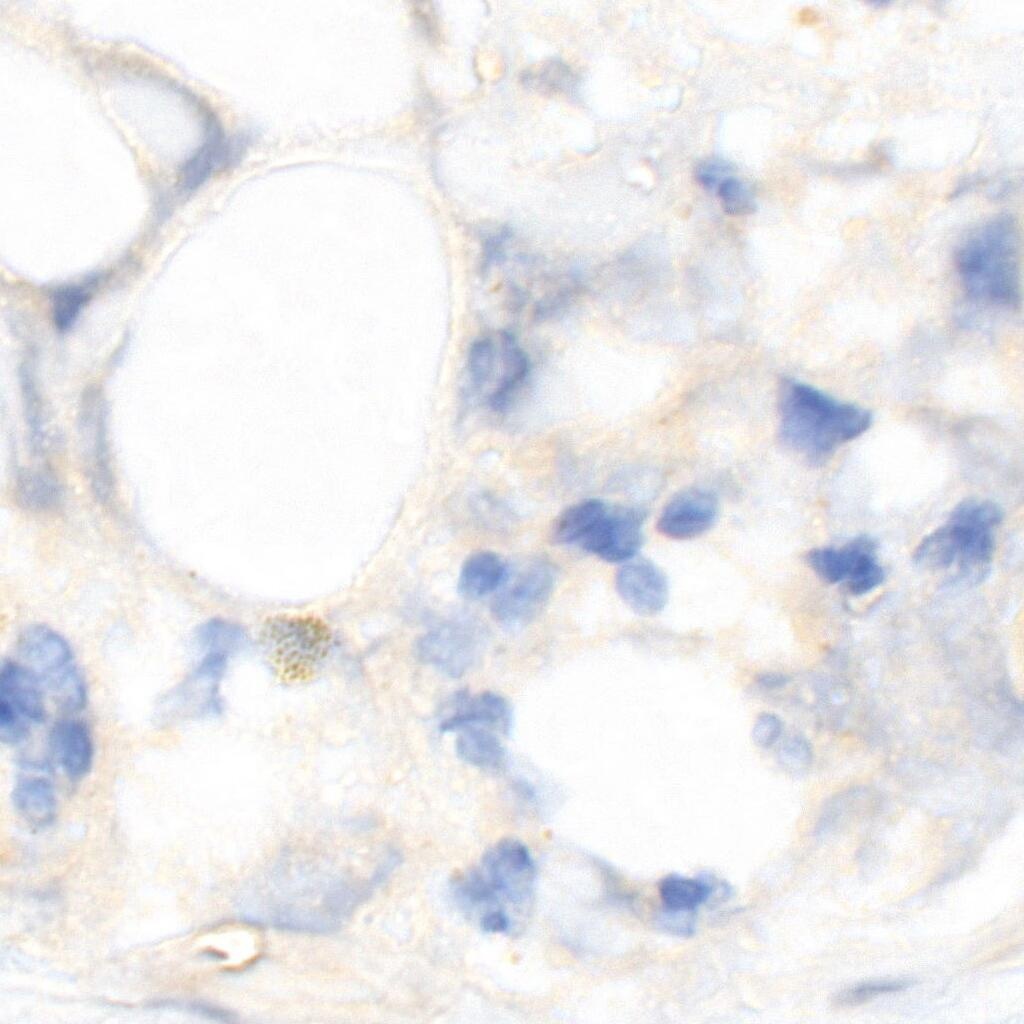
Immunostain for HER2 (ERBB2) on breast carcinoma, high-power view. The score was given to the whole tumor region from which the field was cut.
The region is negative for HER2 by immunohistochemistry (score 0).